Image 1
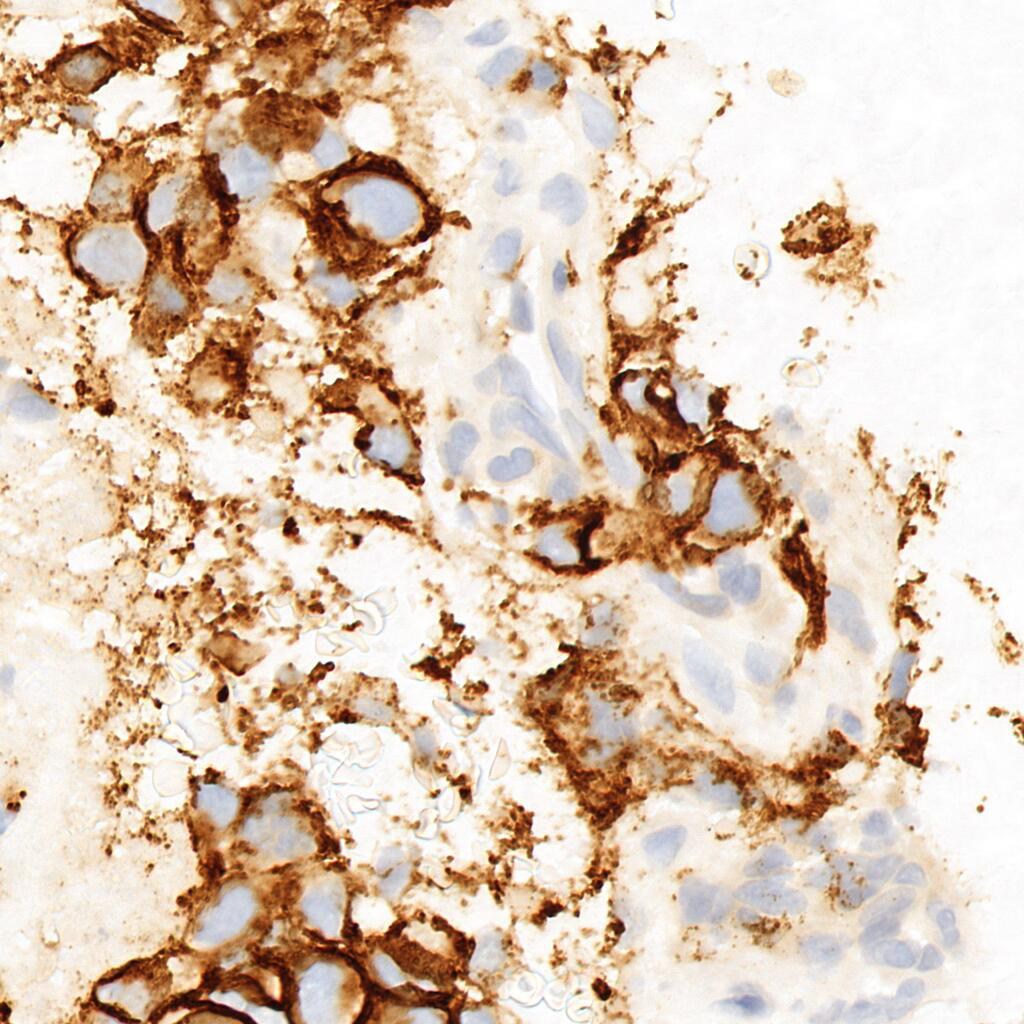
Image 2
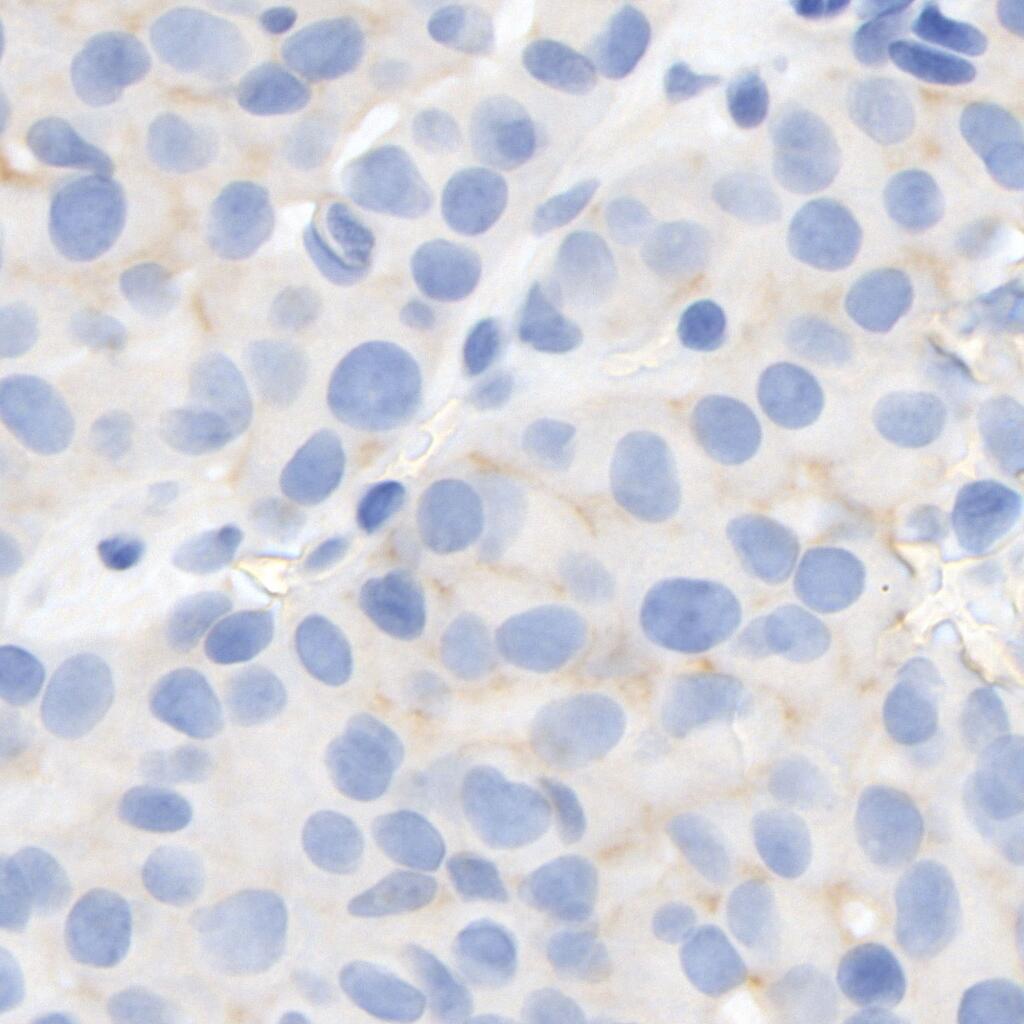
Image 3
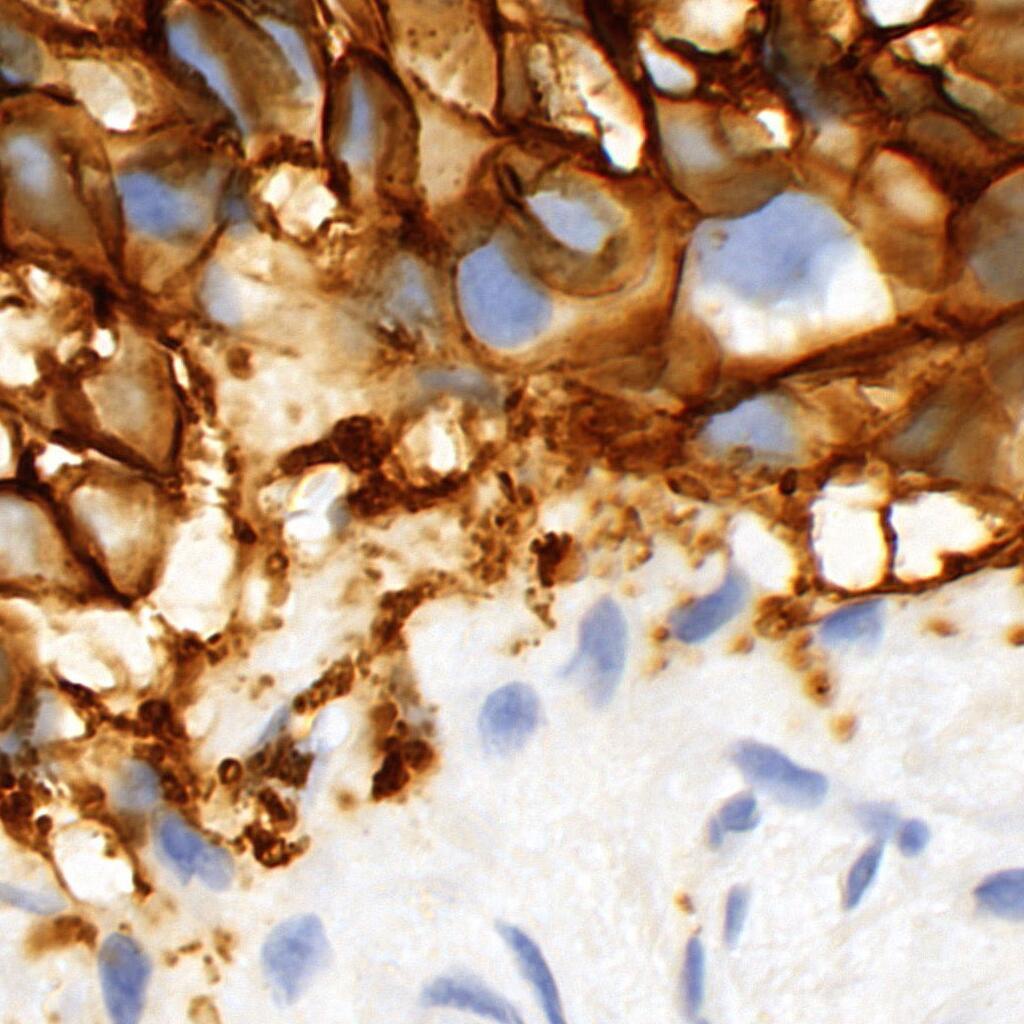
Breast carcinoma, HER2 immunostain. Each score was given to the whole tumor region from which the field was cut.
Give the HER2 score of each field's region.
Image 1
The region scores 3+, which is positive.
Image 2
The region scores 0, which is negative.
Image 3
Region's HER2 IHC score: 3+ (positive).